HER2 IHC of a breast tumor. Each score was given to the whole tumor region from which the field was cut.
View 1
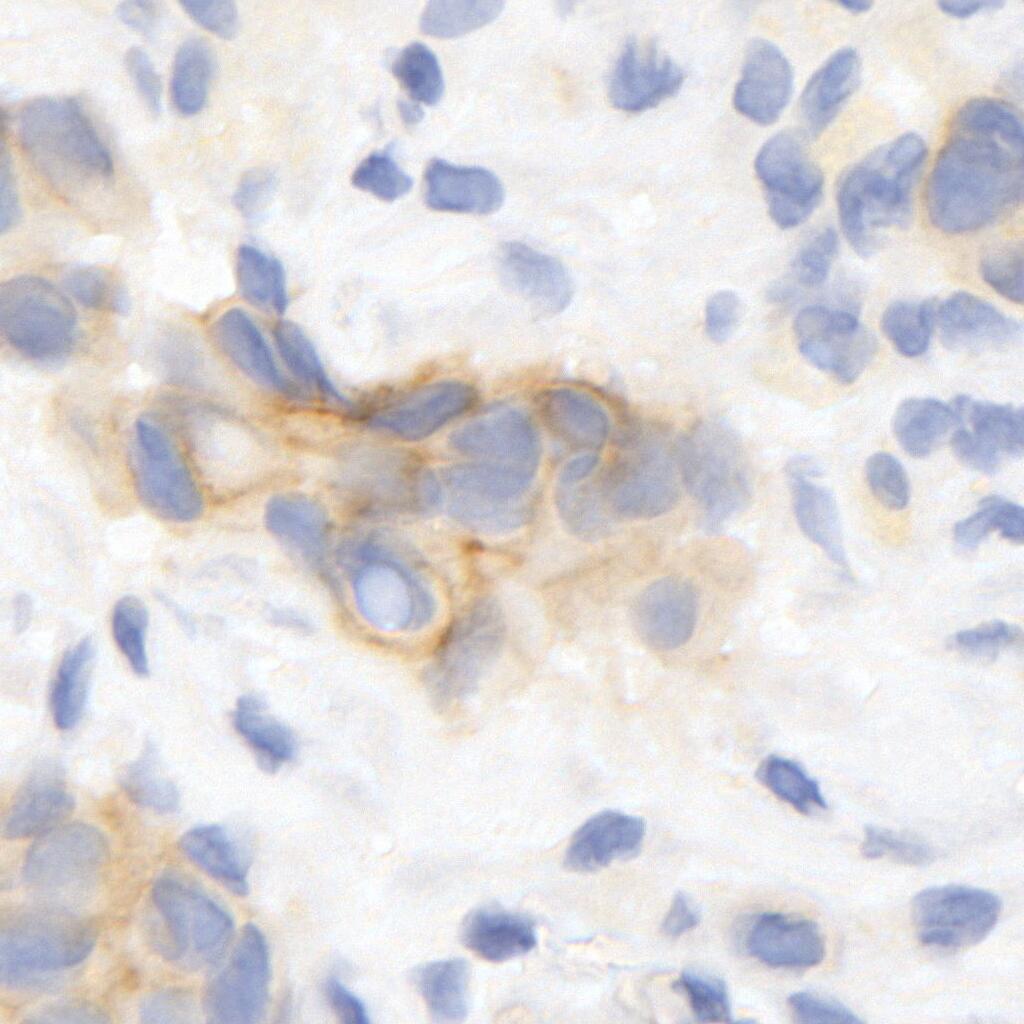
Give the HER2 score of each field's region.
The region scores 1+, a score defined as faint or weak, incomplete membrane staining. The result is negative.
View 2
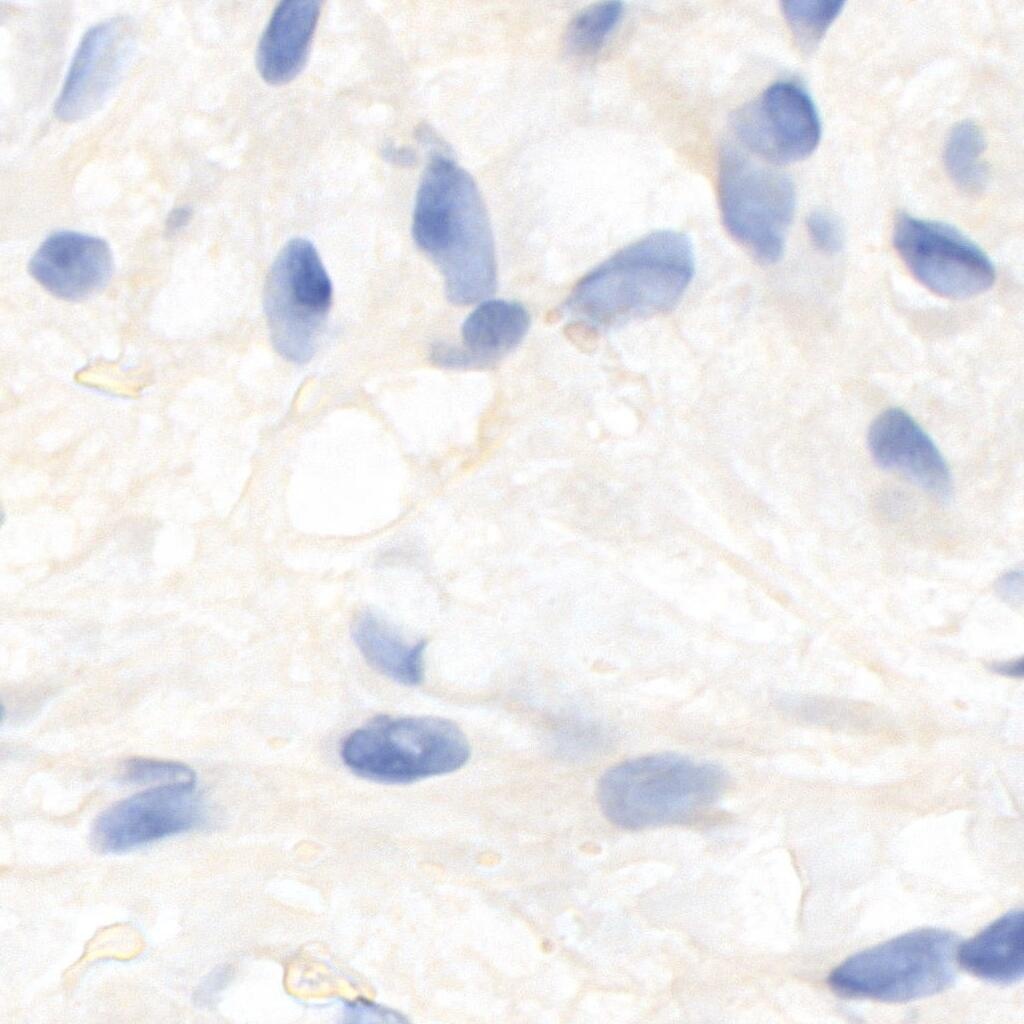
The region is negative for HER2 by immunohistochemistry (score 0).
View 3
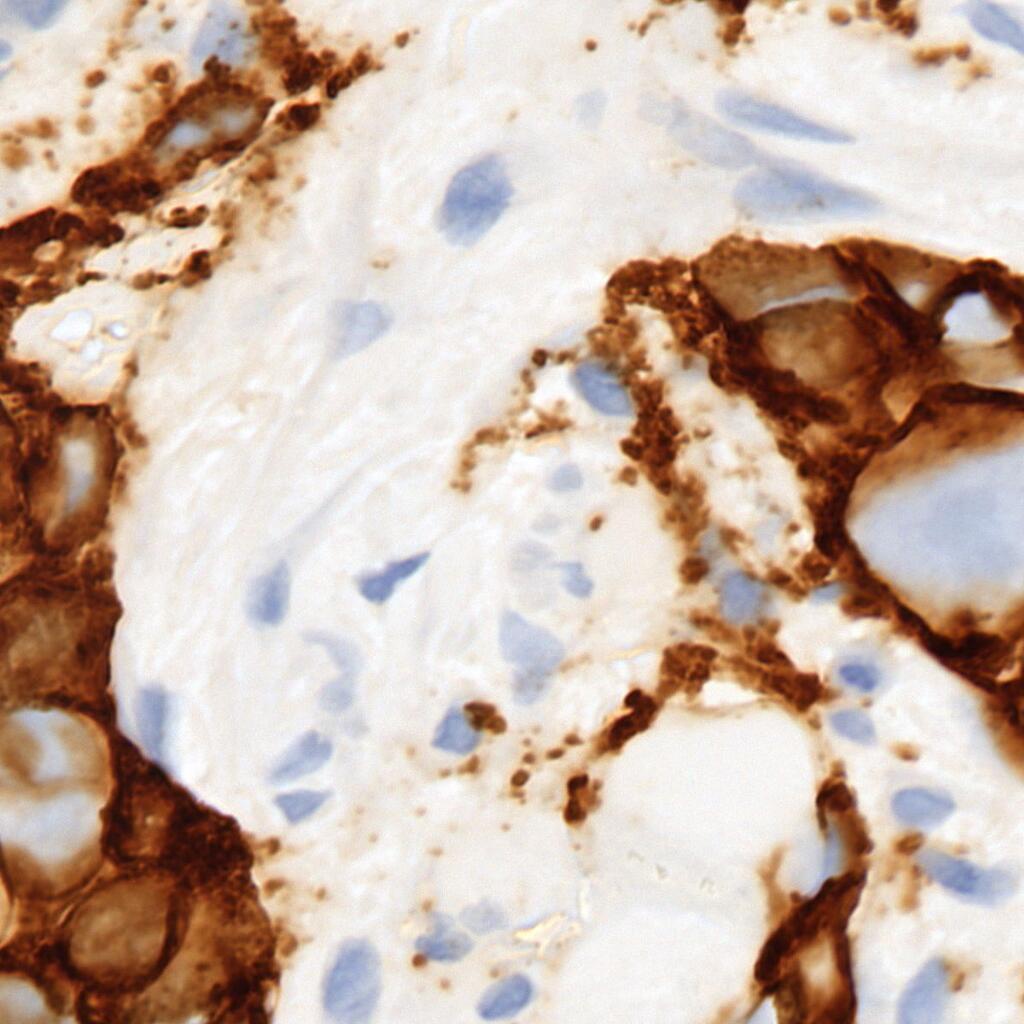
Region's HER2 IHC score: 3+, positive.